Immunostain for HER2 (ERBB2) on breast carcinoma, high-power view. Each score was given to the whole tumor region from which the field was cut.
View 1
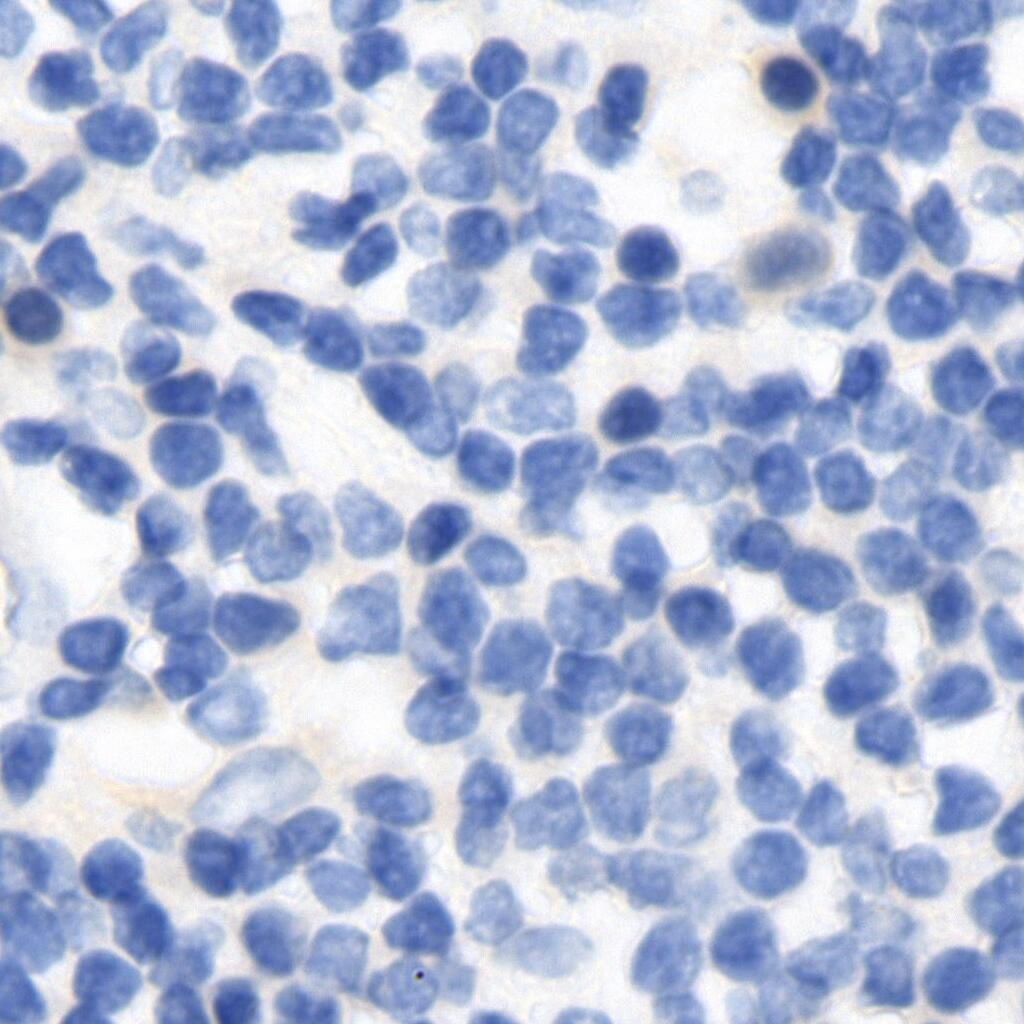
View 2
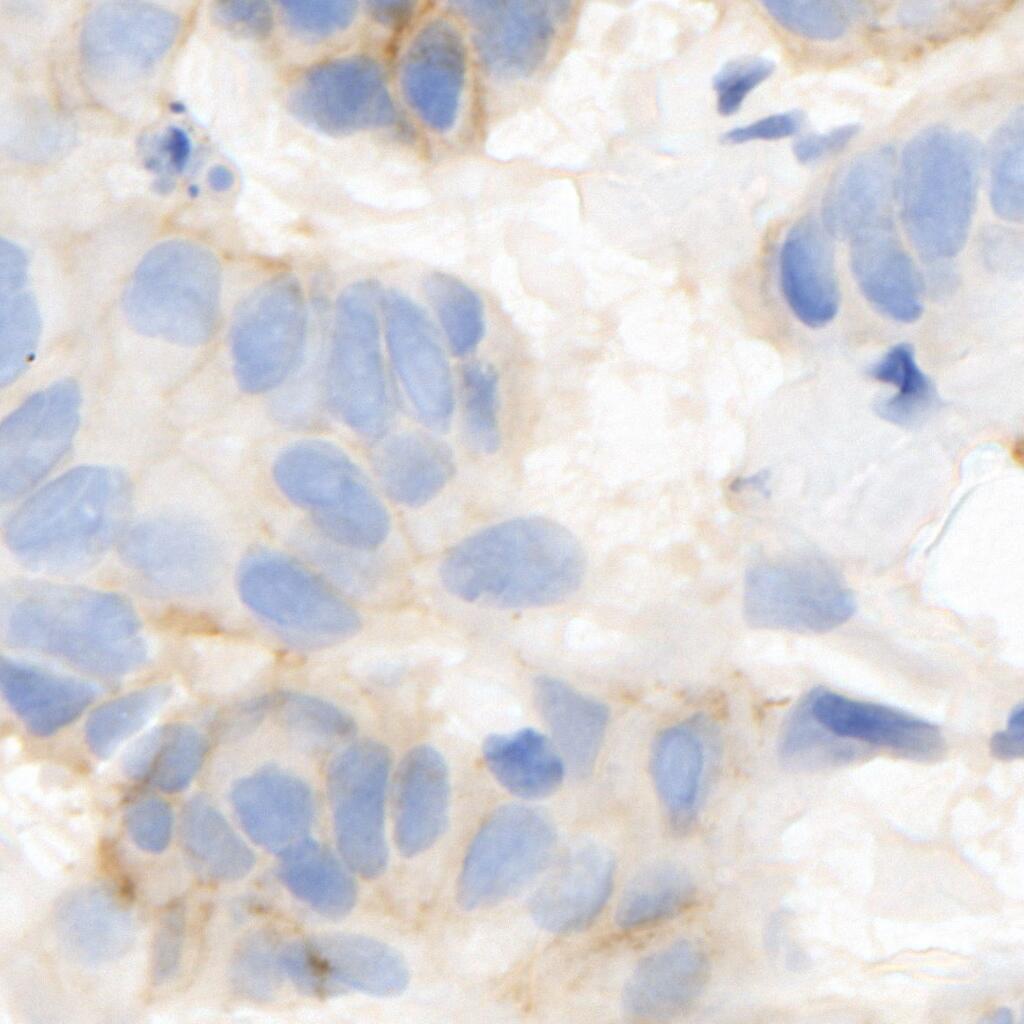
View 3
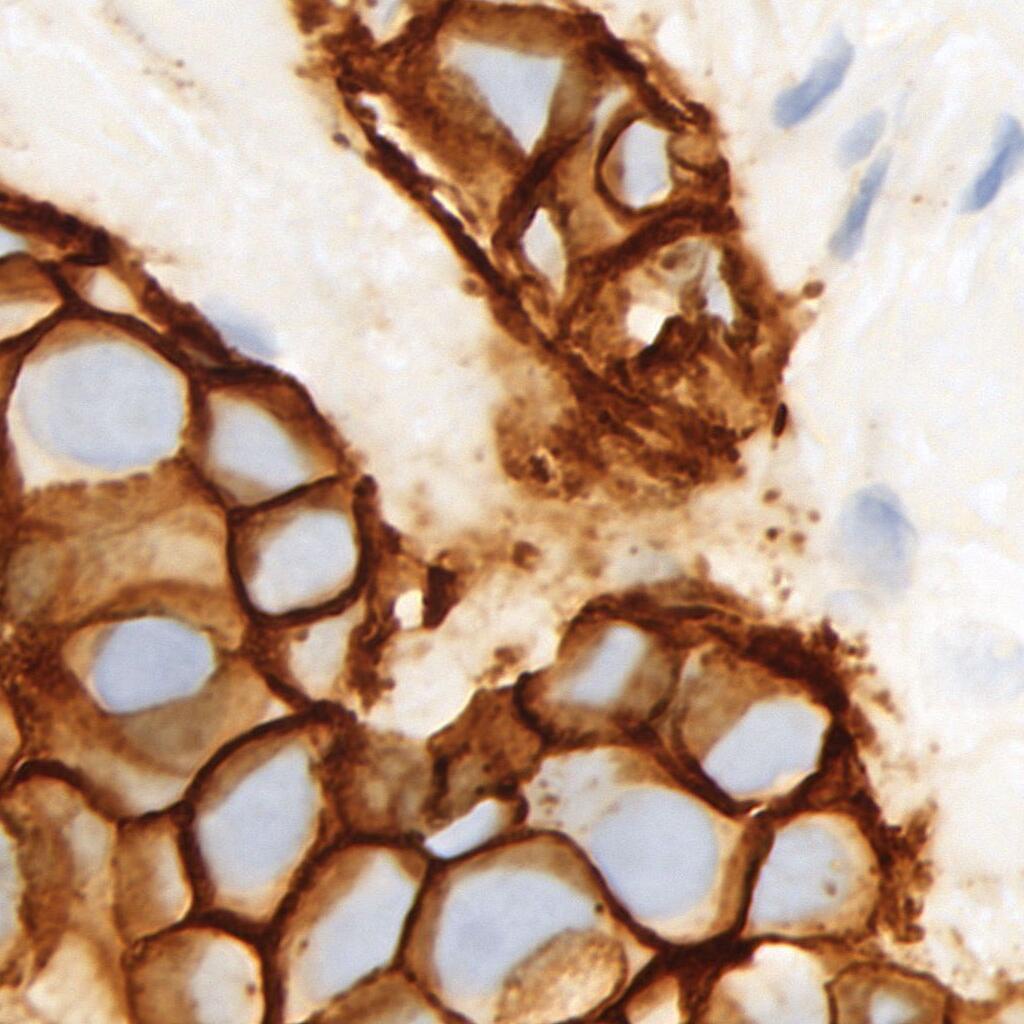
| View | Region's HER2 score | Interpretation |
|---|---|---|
| 1 | 0 | negative |
| 2 | 1+ | negative |
| 3 | 3+ | positive |